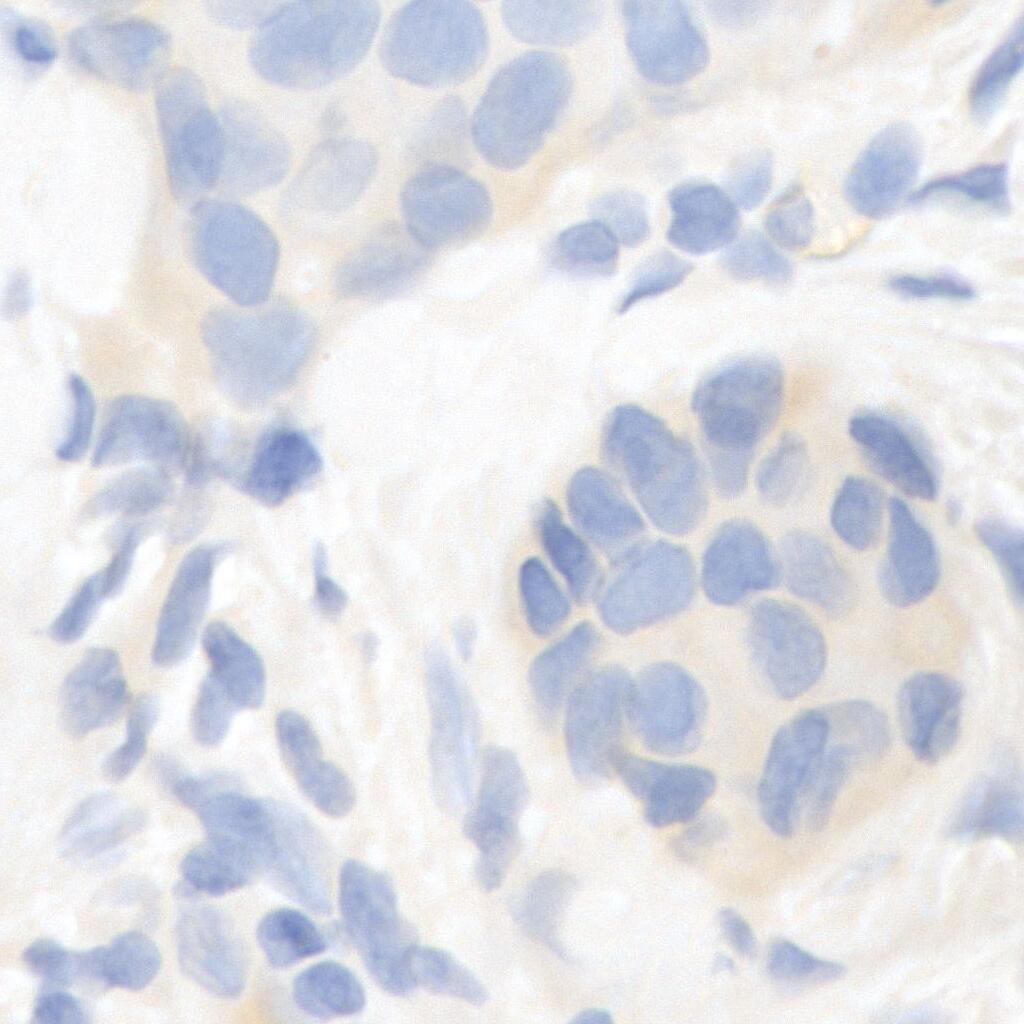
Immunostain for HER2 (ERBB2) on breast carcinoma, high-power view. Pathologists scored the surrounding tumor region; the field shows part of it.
Region's HER2 IHC score: 0
Interpretation: negative